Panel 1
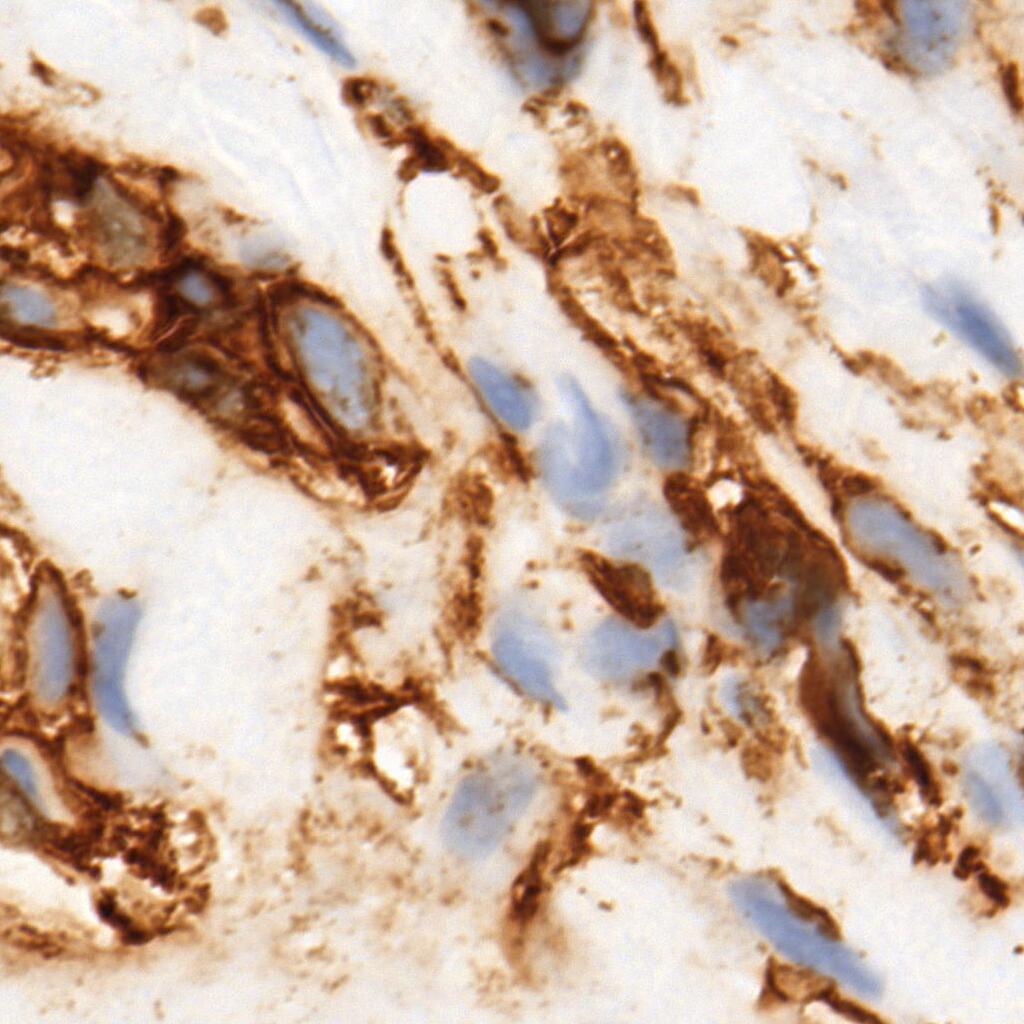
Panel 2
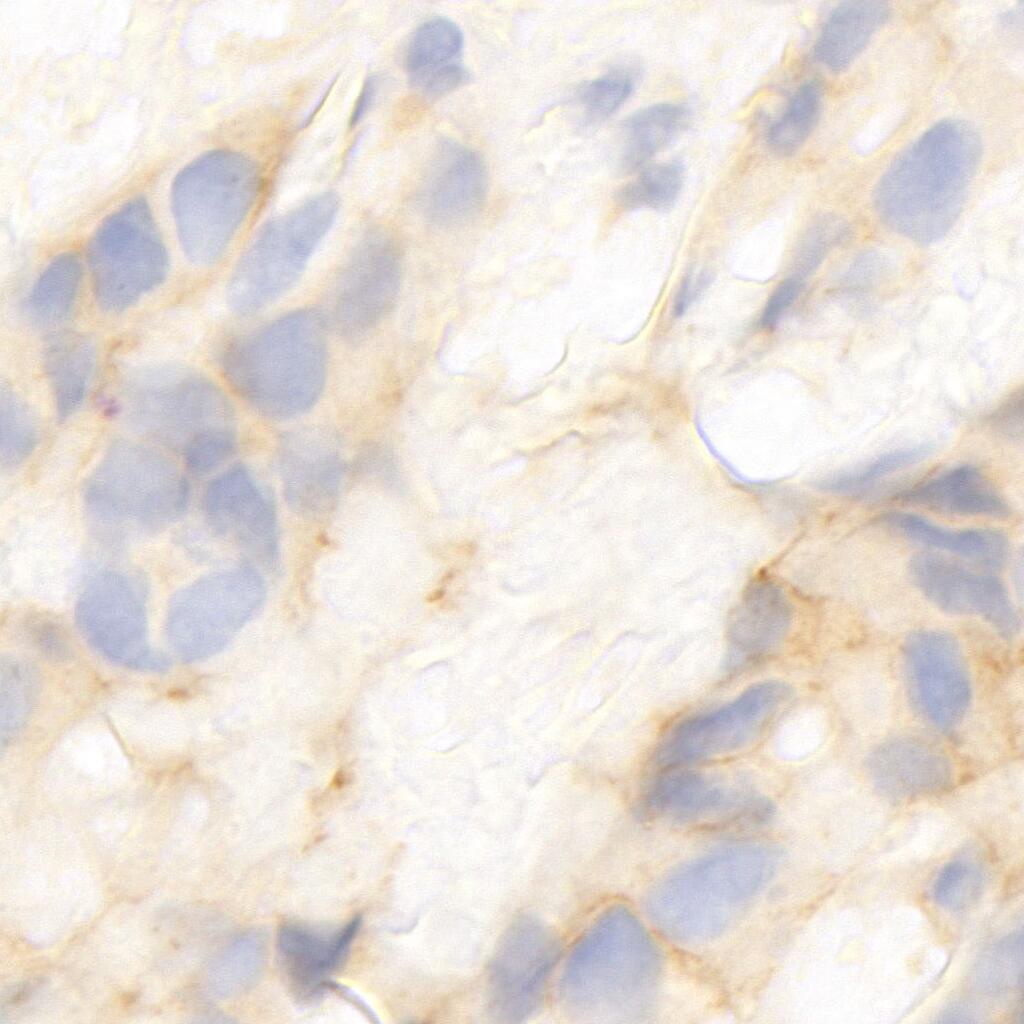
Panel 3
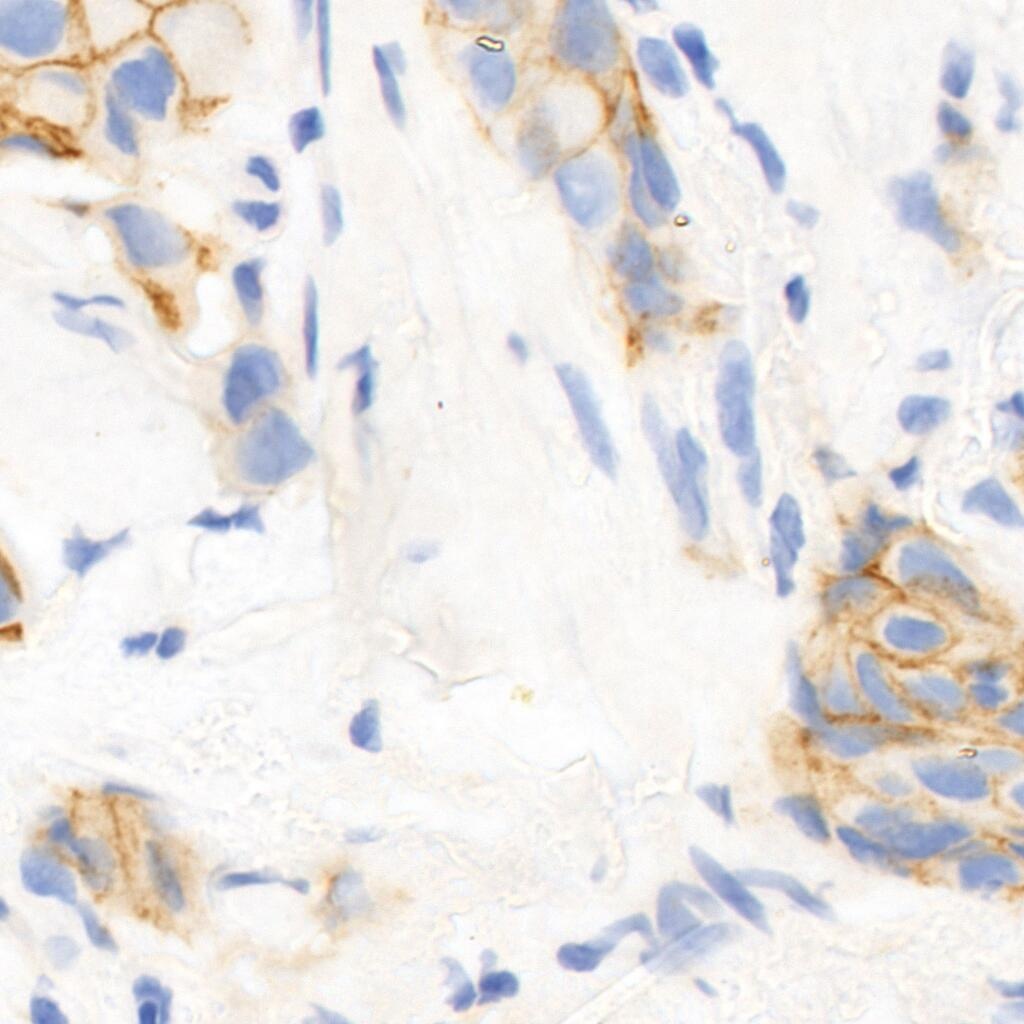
HER2 IHC of a breast tumor.
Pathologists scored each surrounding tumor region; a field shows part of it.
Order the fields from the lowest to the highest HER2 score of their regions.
Panel 2 (1+), Panel 3 (2+), Panel 1 (3+).
Panel 1: positive.
Panel 2: negative.
Panel 3: equivocal.